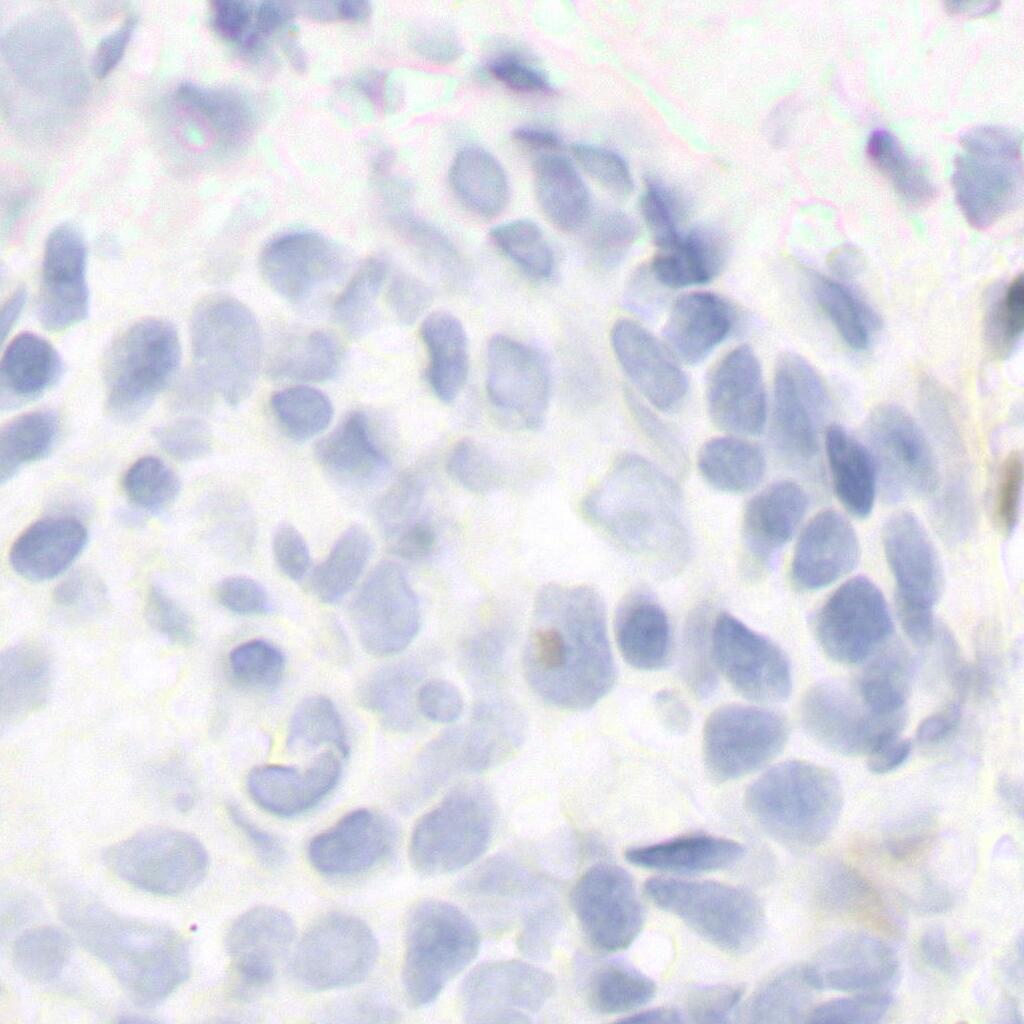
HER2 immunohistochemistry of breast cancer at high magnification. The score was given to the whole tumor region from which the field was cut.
Region's HER2 IHC score: 0 (negative). A patient's HER2 score is read over the whole tumor, not one field.